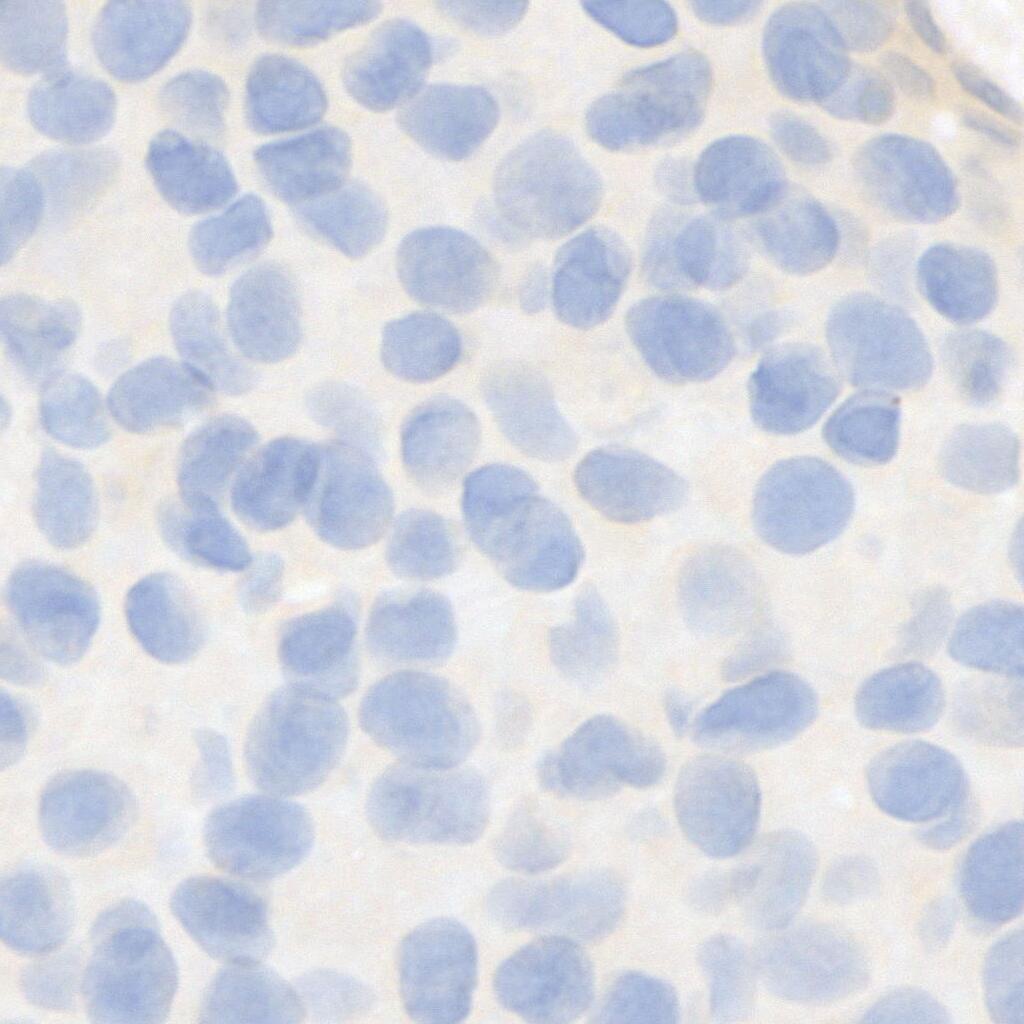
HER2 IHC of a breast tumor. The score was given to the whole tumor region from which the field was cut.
{"region_her2_ihc_score": "0", "interpretation": "negative"}